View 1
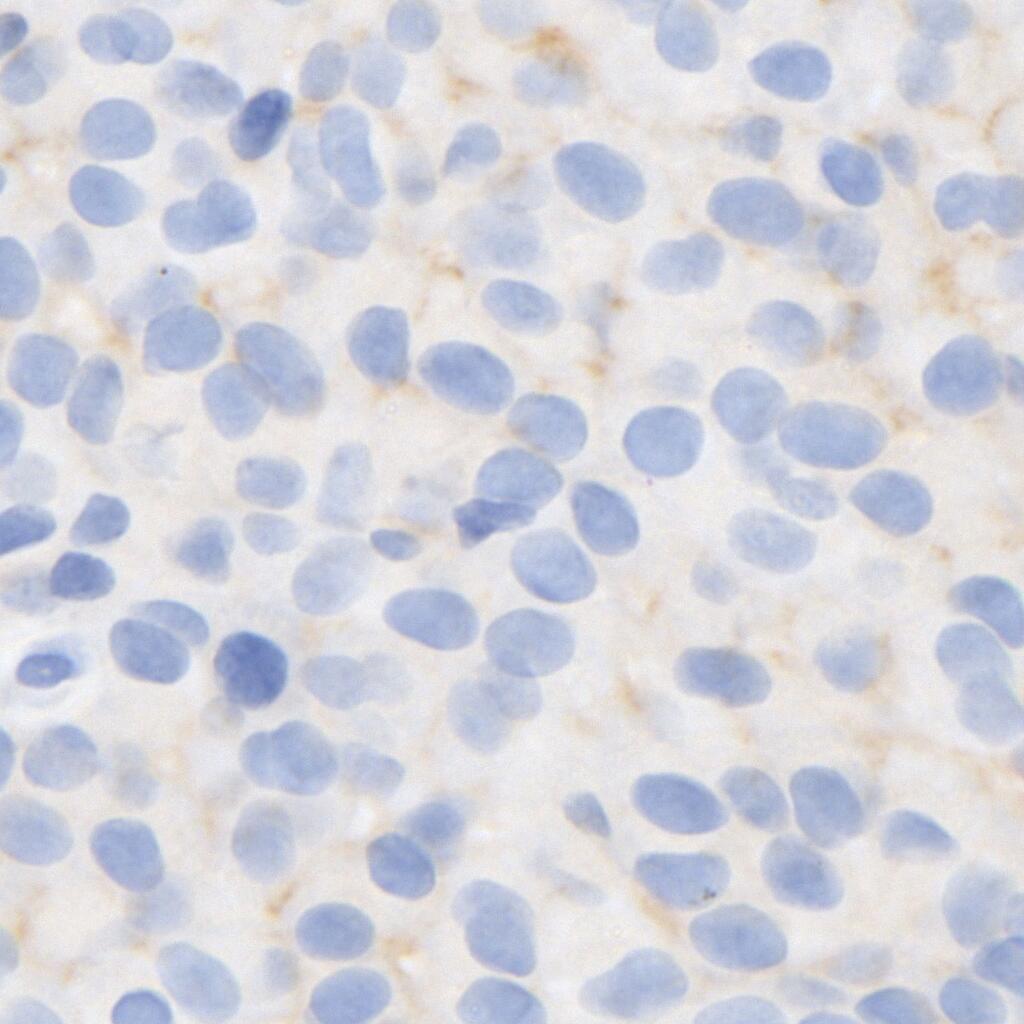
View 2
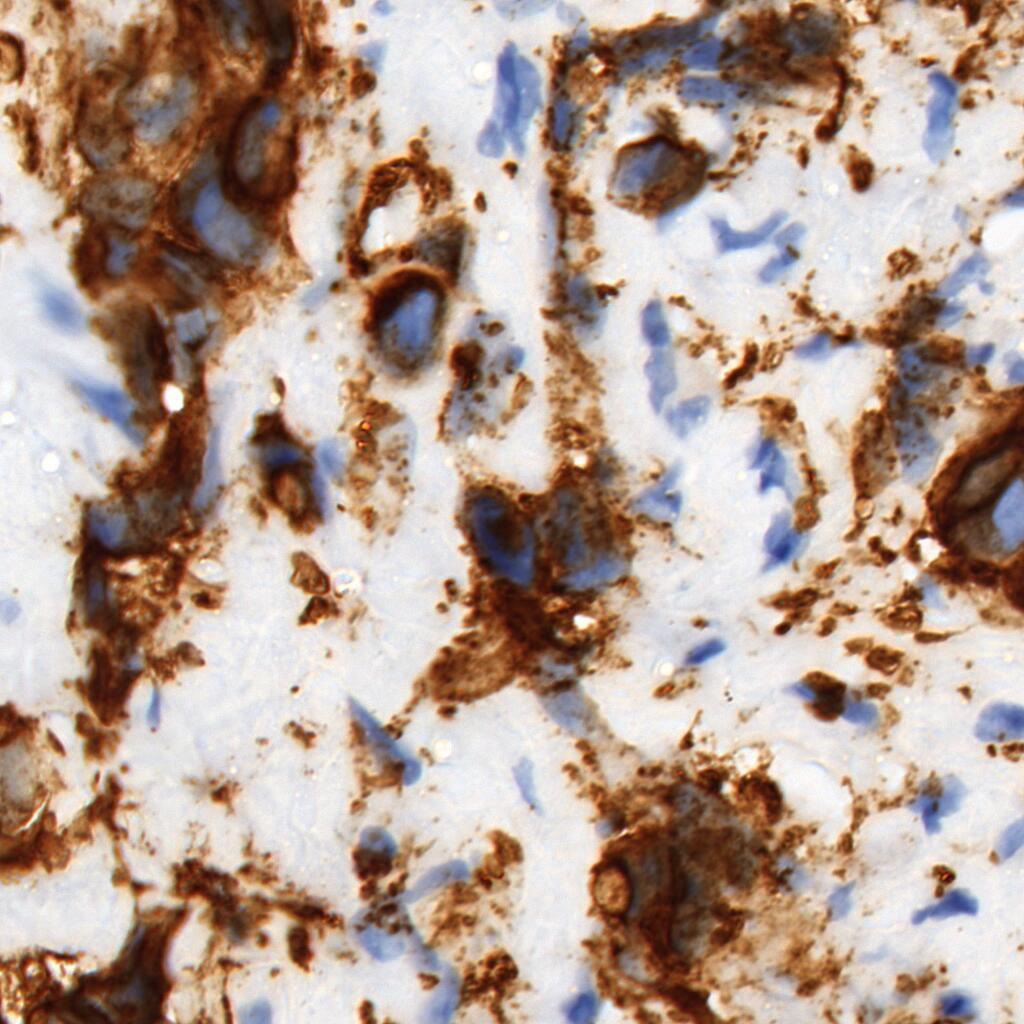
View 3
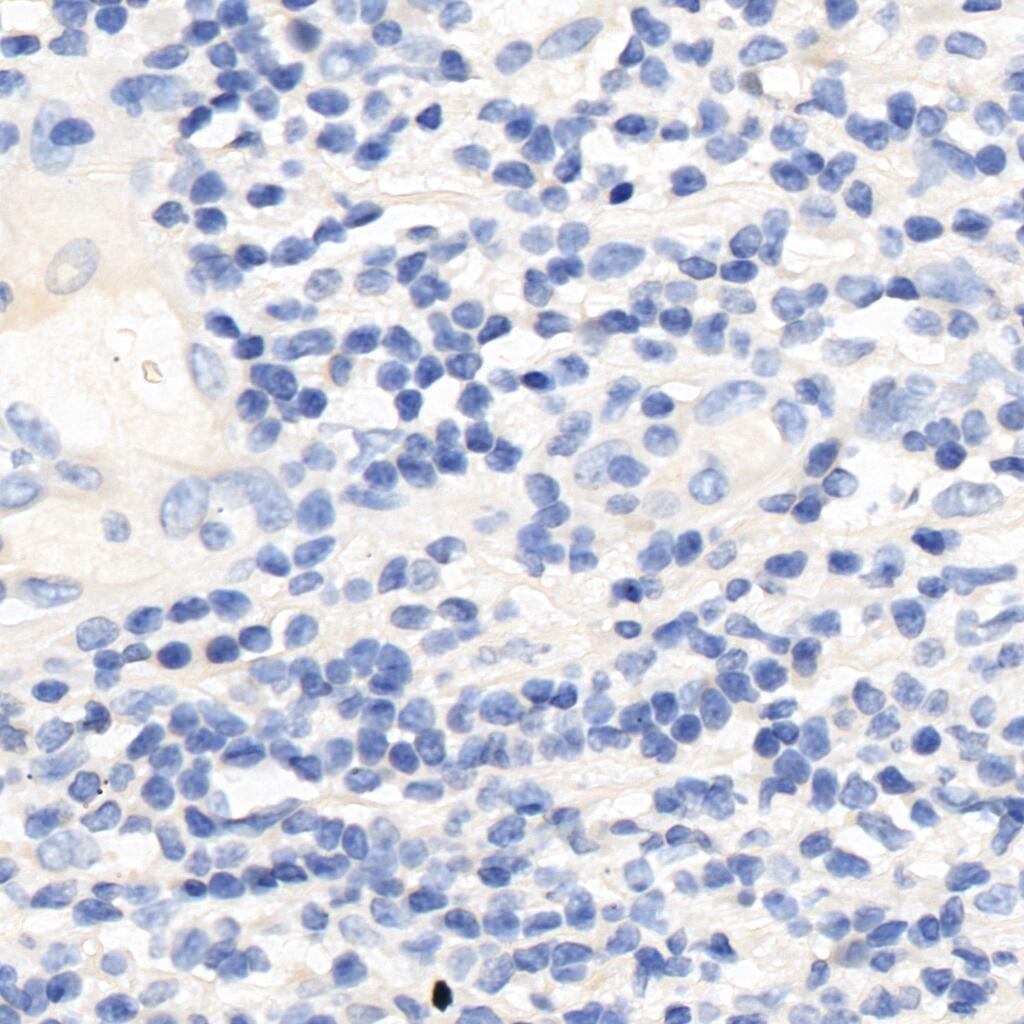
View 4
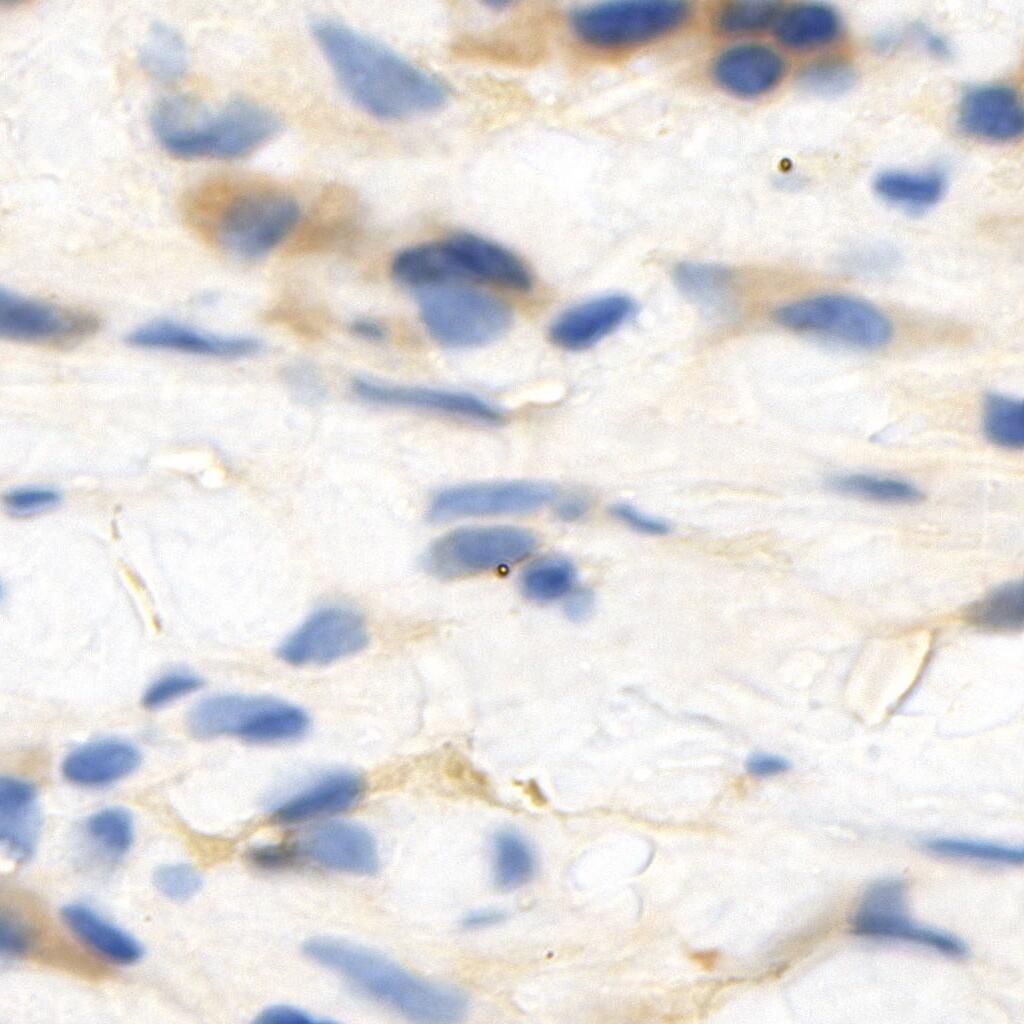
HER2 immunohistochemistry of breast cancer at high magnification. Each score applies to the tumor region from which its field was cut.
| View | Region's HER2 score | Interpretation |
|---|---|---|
| 1 | 0 | negative |
| 2 | 3+ | positive |
| 3 | 0 | negative |
| 4 | 0 | negative |